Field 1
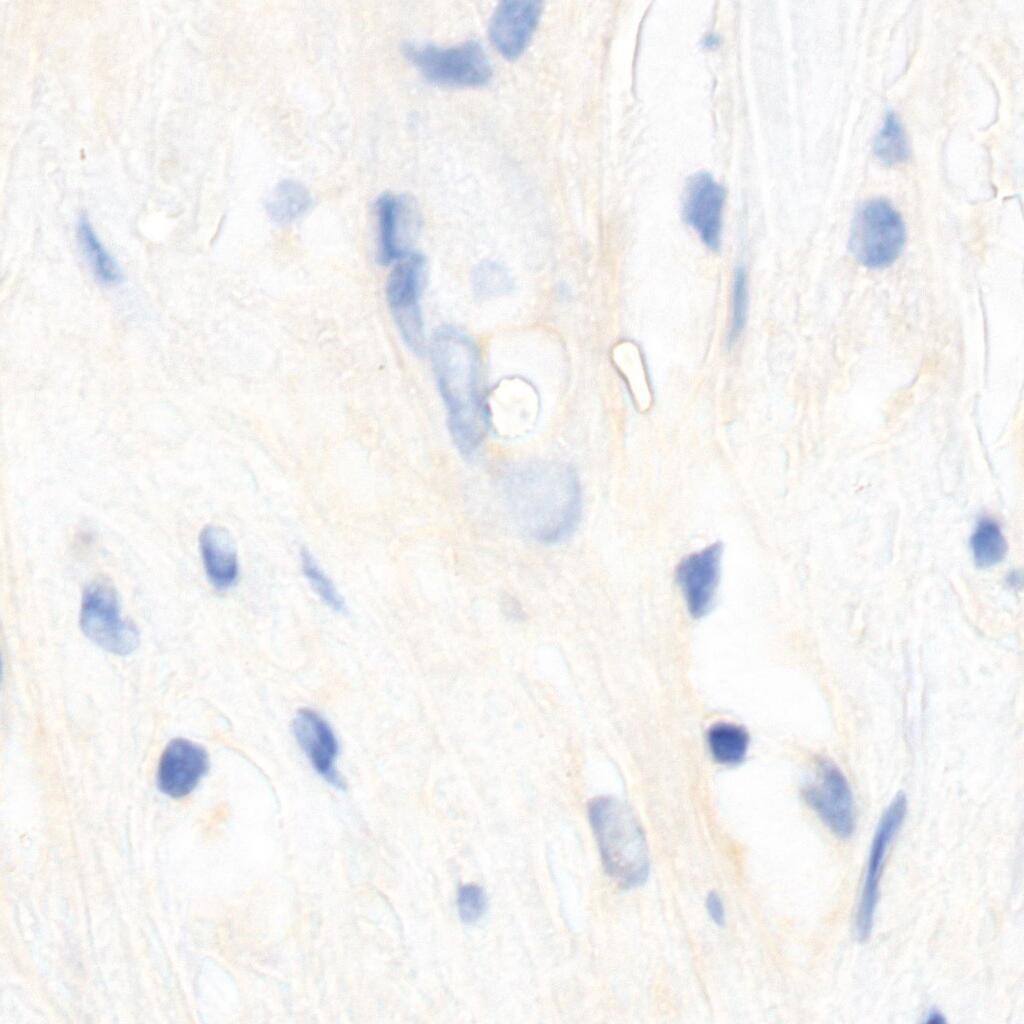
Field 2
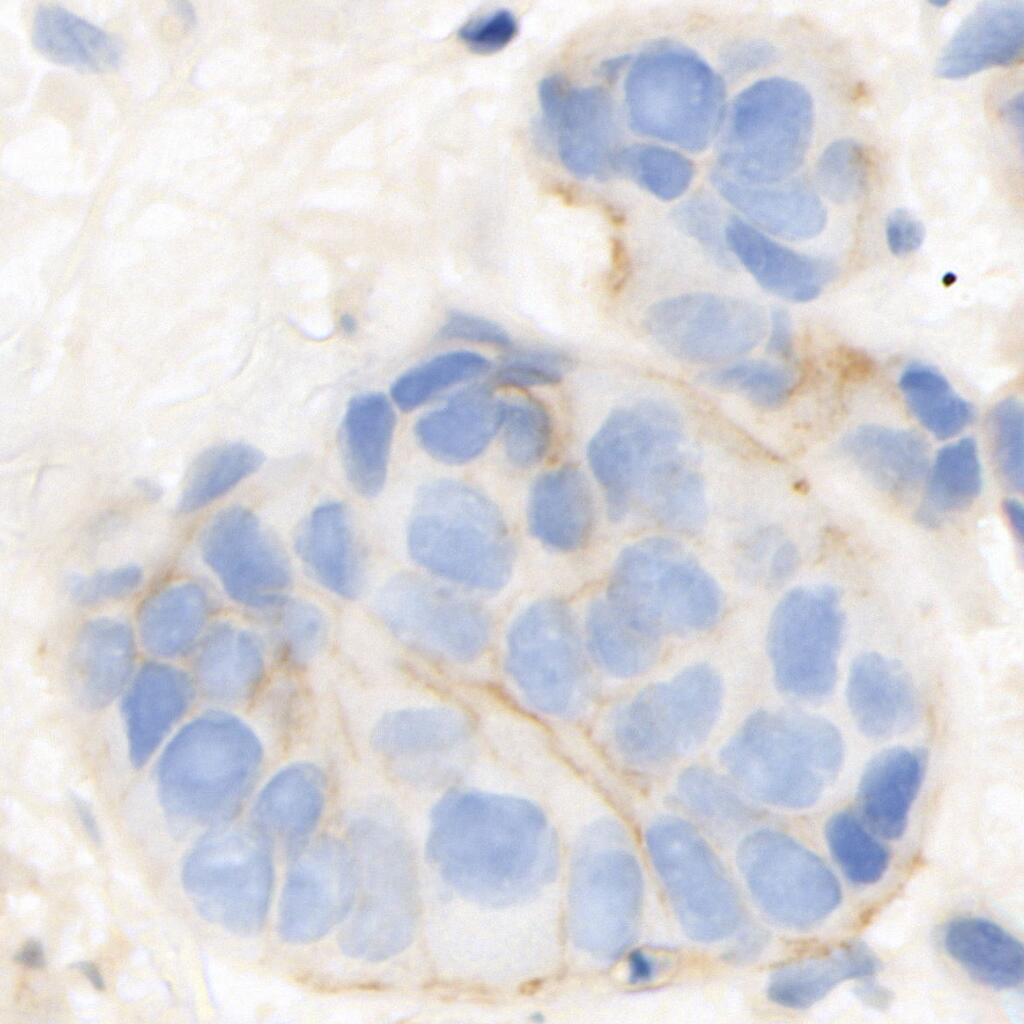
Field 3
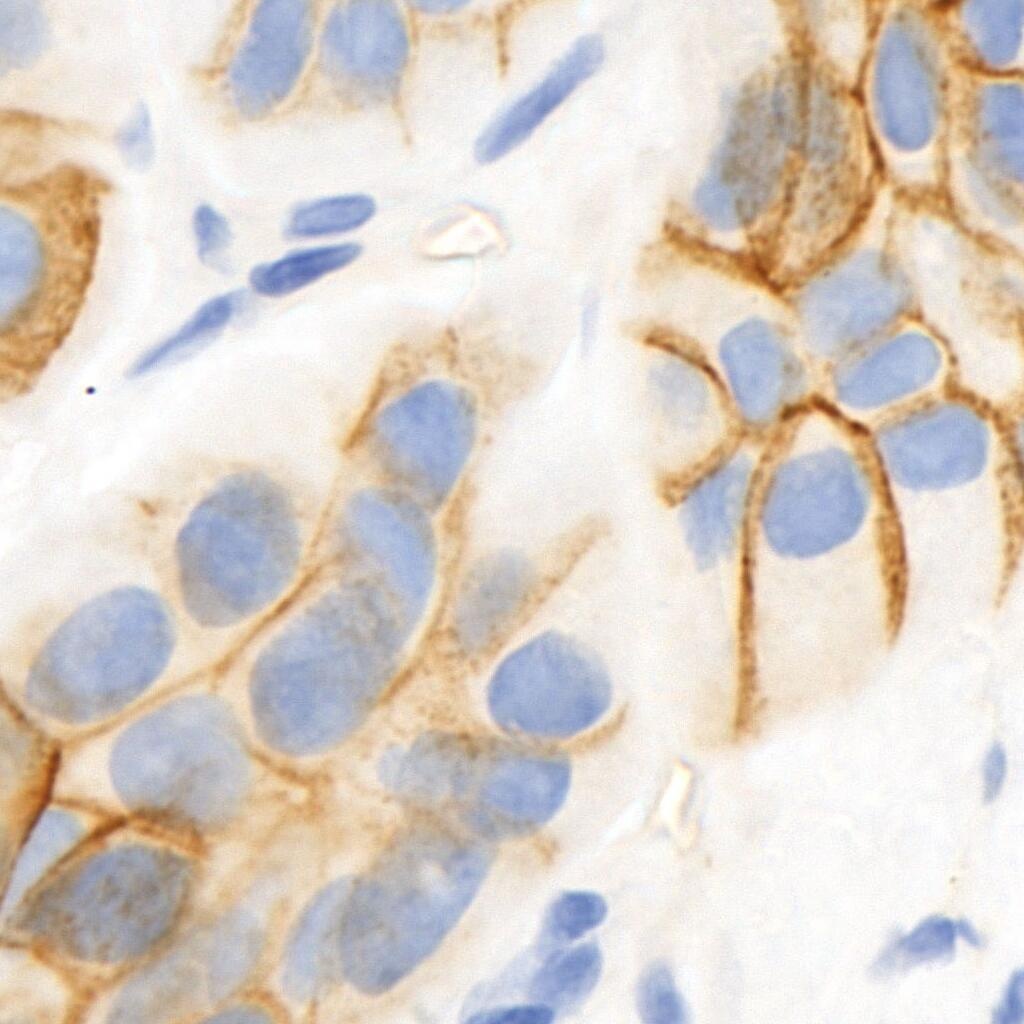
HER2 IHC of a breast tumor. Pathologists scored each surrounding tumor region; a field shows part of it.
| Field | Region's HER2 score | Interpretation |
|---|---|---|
| 1 | 0 | negative |
| 2 | 1+ | negative |
| 3 | 2+ | equivocal |